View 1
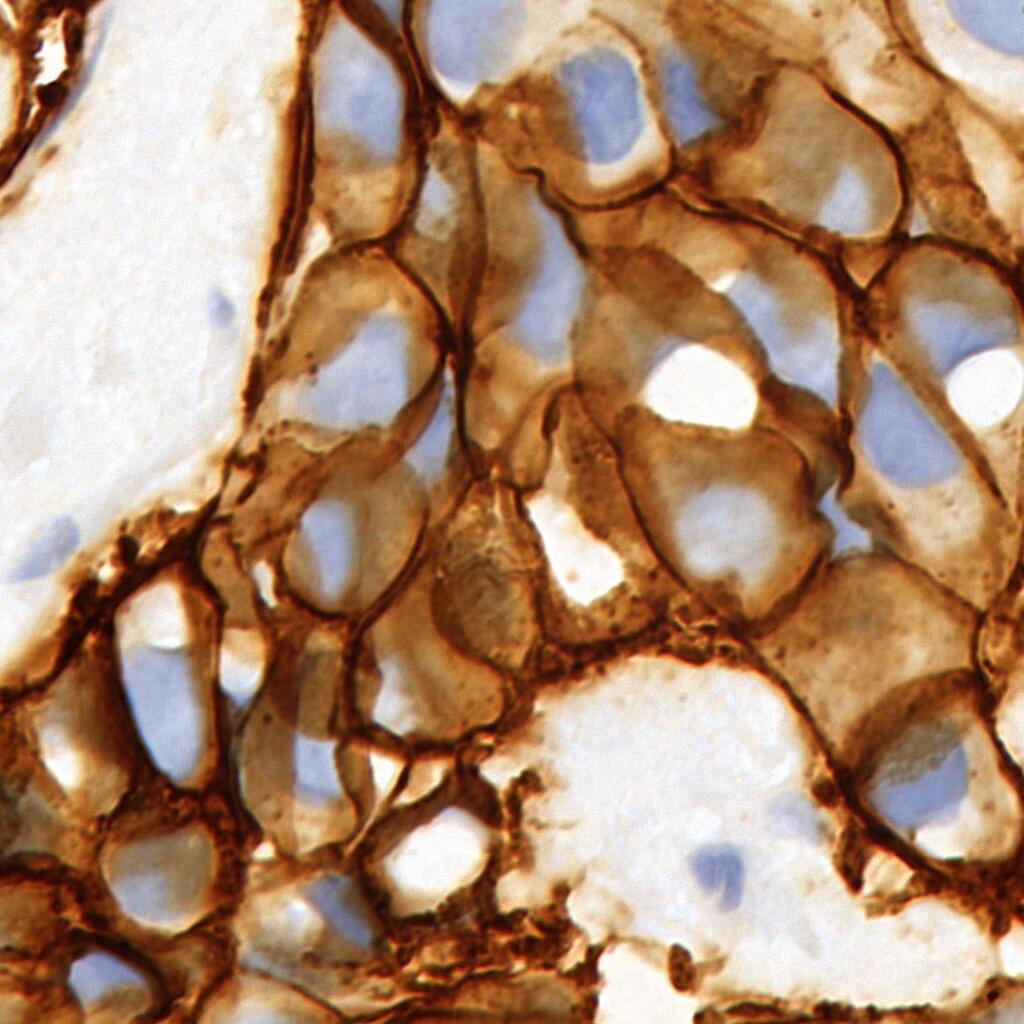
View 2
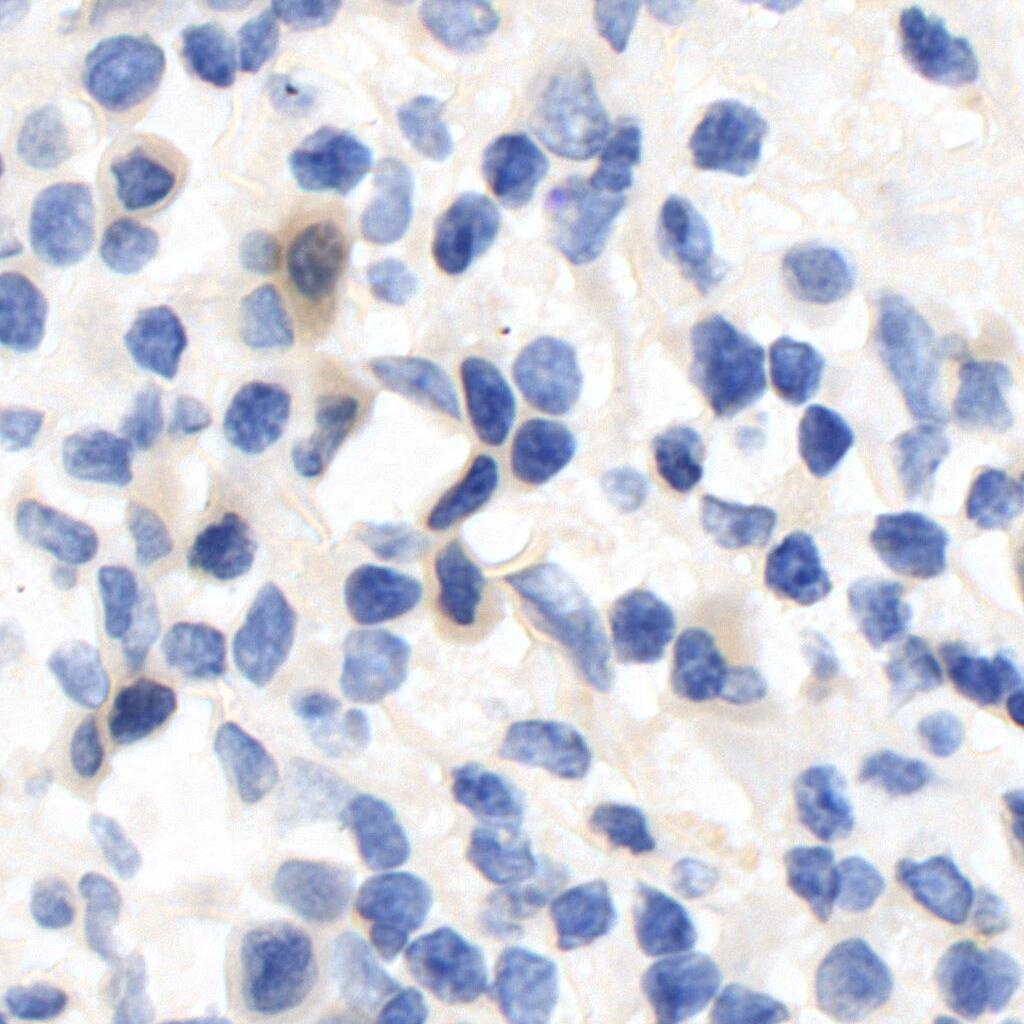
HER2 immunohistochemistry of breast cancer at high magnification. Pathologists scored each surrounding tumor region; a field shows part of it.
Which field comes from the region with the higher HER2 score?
The region of View 1 (3+) scores higher than the region of View 2 (0).
View 1: positive.
View 2: negative.